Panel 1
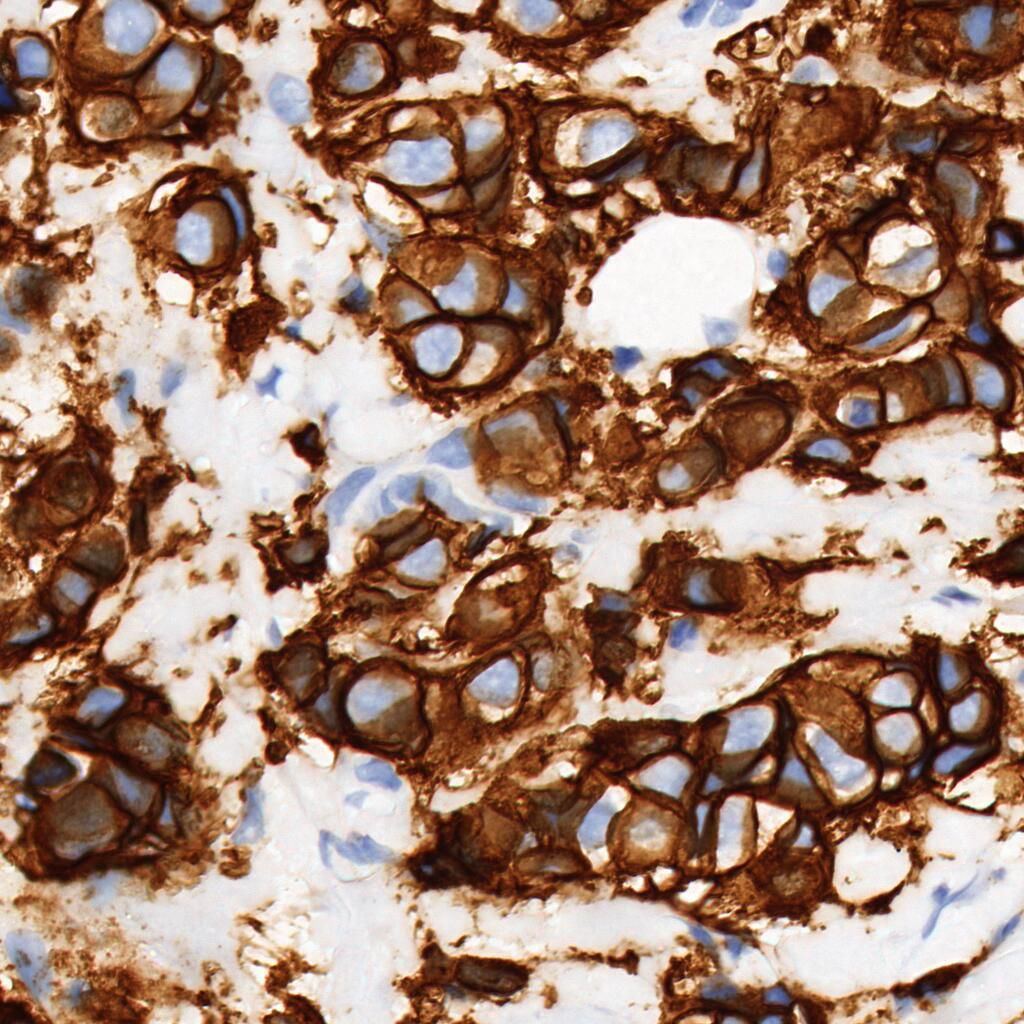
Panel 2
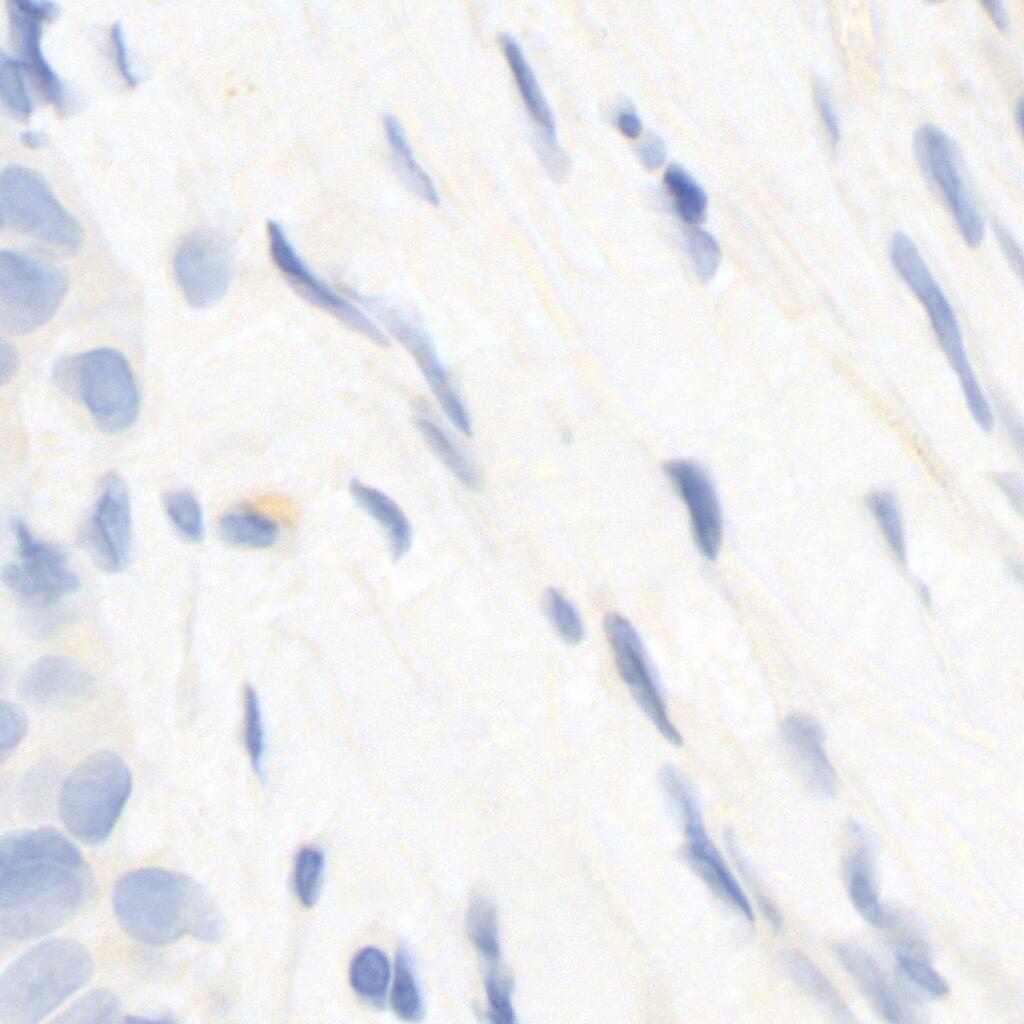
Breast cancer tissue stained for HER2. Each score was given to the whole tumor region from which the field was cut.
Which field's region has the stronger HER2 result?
The region of Panel 1 (3+) scores higher than the region of Panel 2 (0).
Panel 1: positive.
Panel 2: negative.